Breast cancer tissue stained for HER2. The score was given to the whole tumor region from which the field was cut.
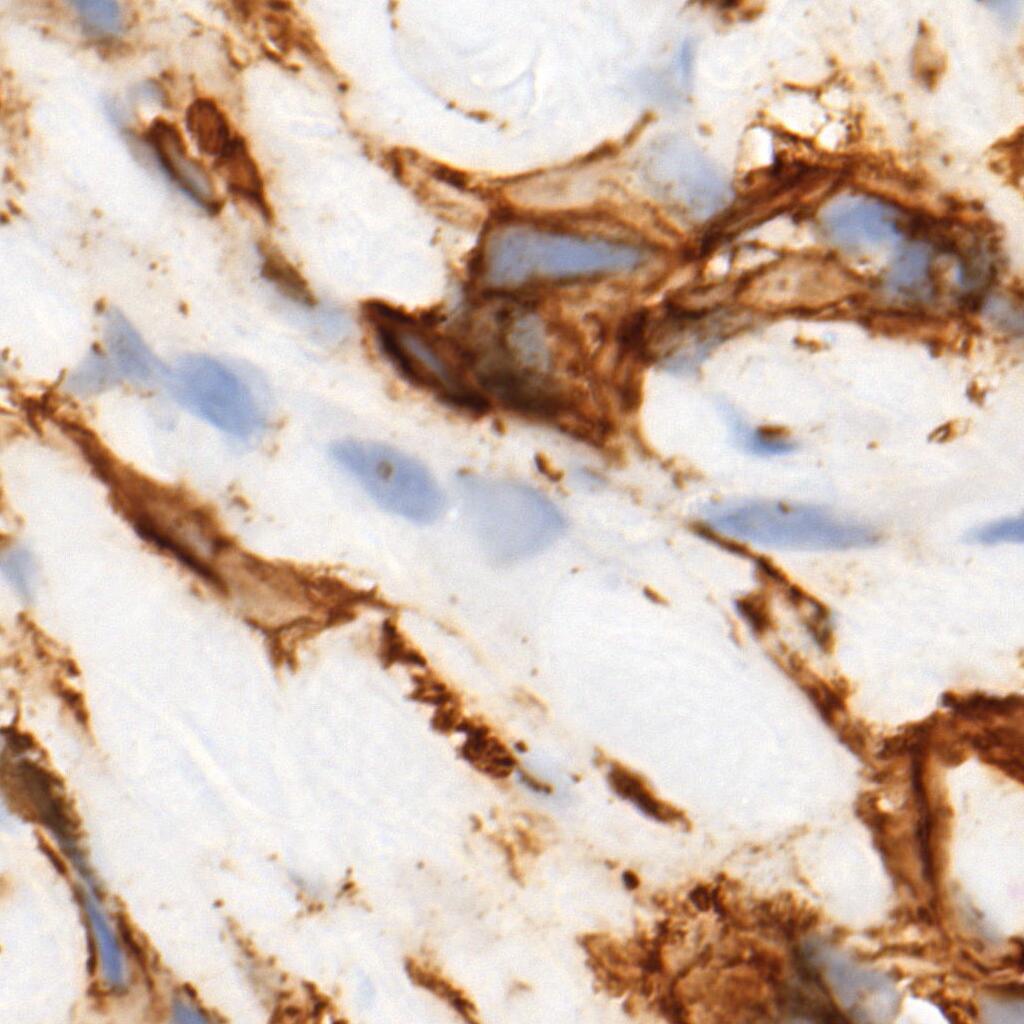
HER2 score of the region: 3+
Interpretation: positive